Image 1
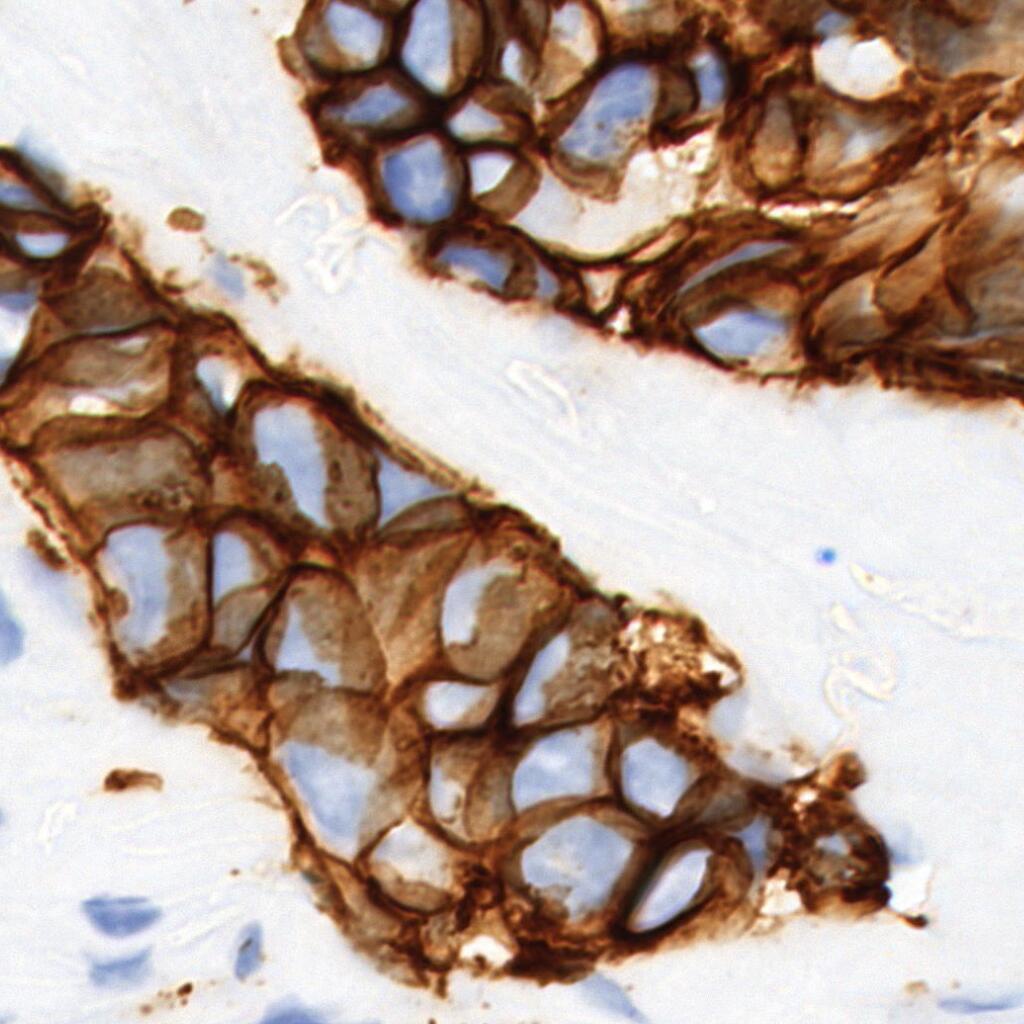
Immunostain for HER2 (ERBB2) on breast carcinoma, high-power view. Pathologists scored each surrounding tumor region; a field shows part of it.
HER2 score of the region: 3+
Interpretation: positive
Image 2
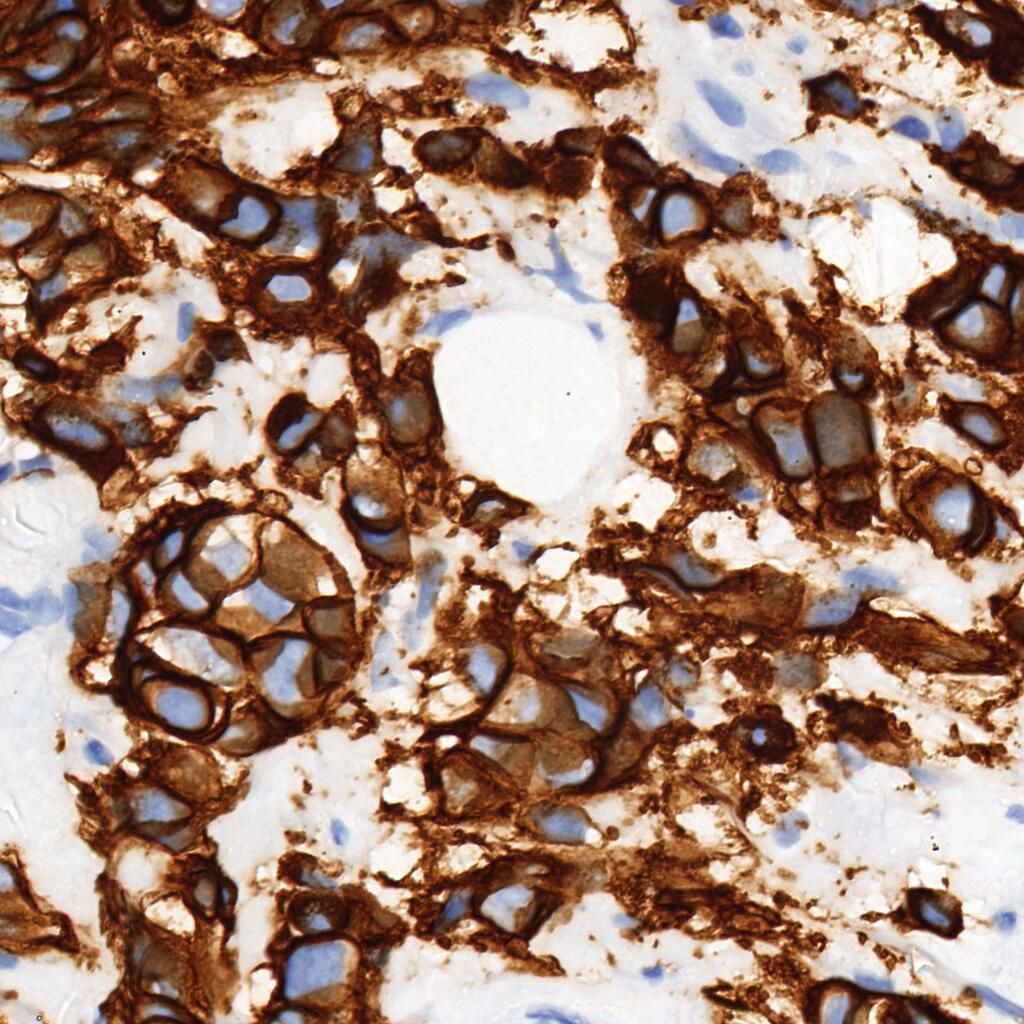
HER2 score of the region: 3+
Interpretation: positive